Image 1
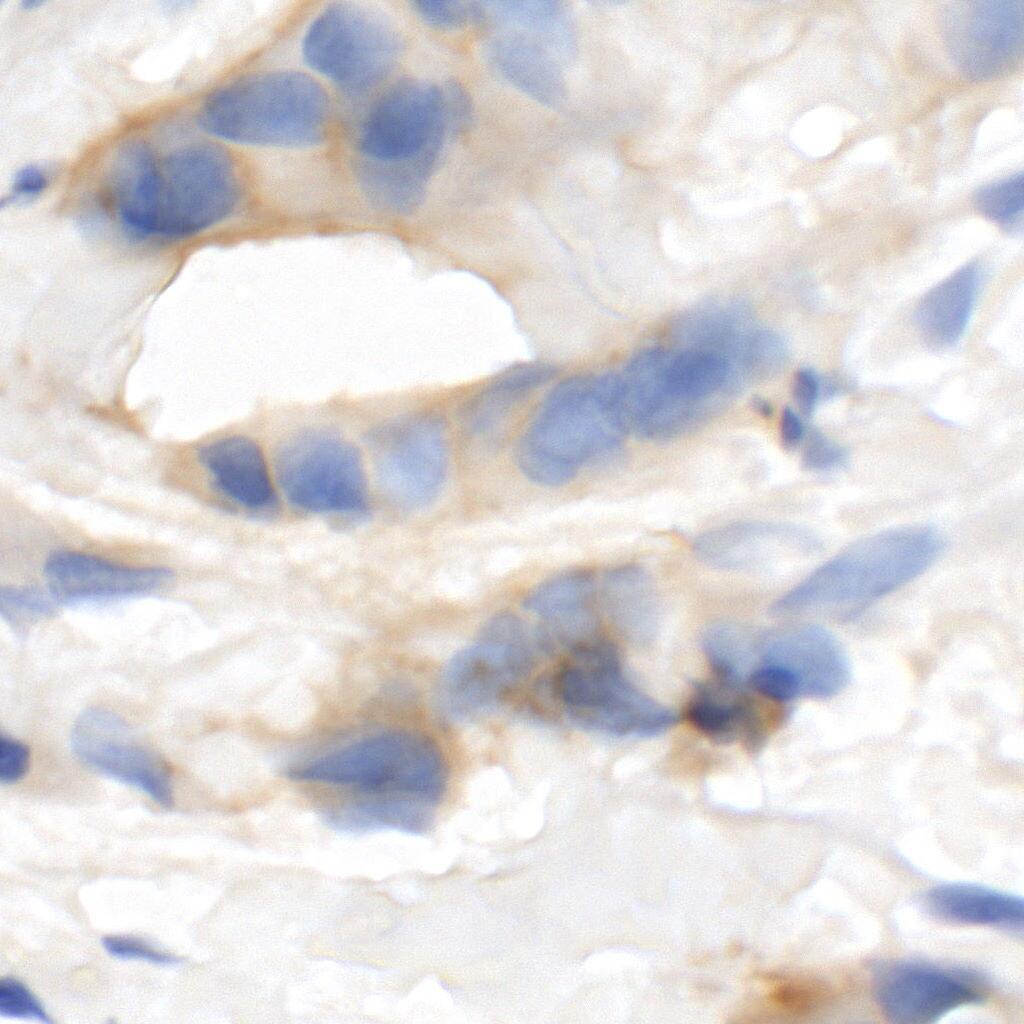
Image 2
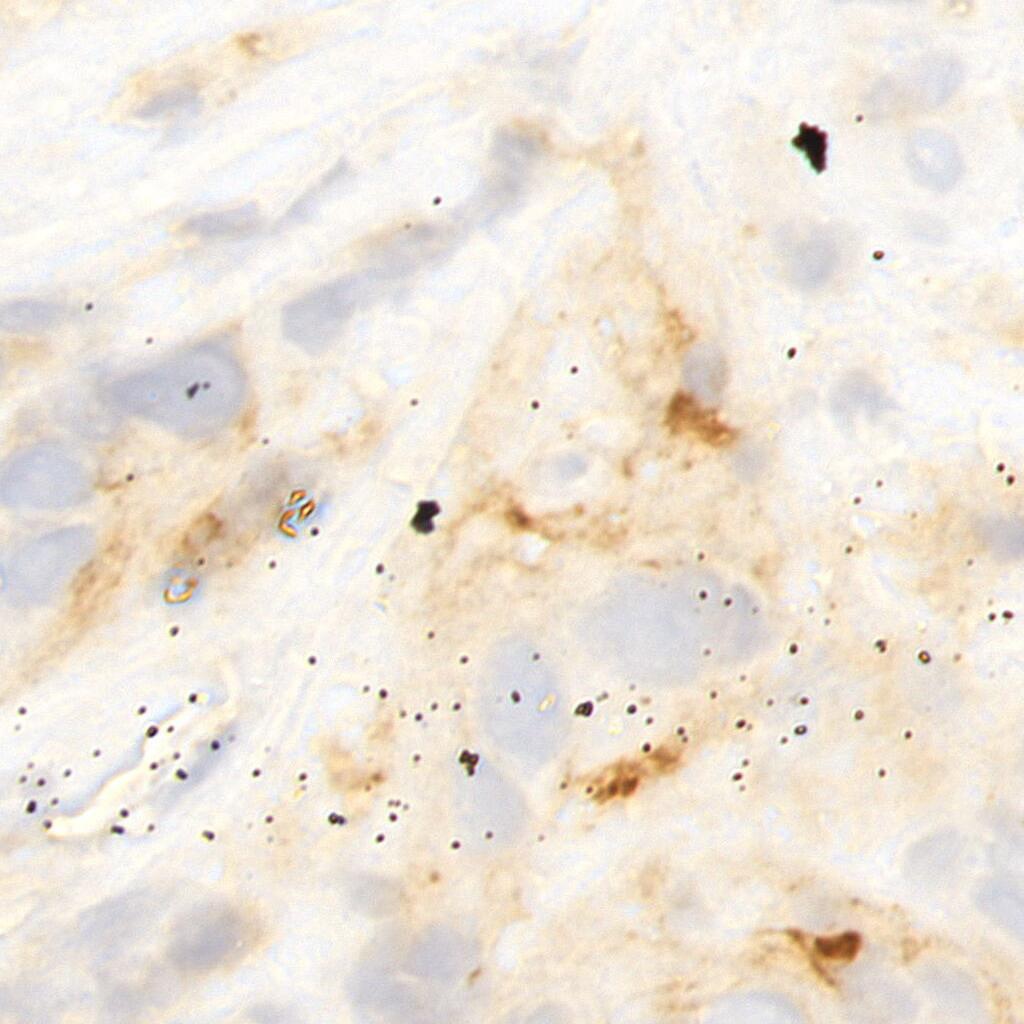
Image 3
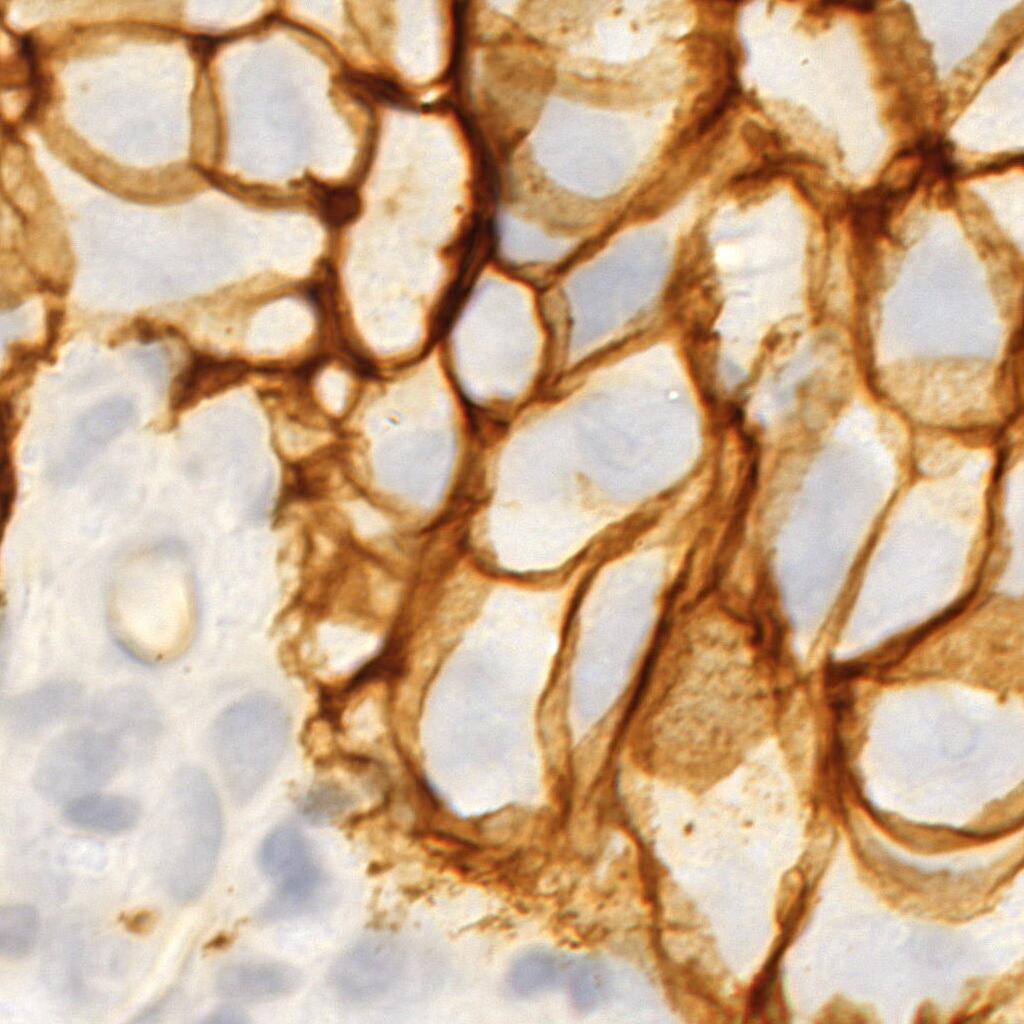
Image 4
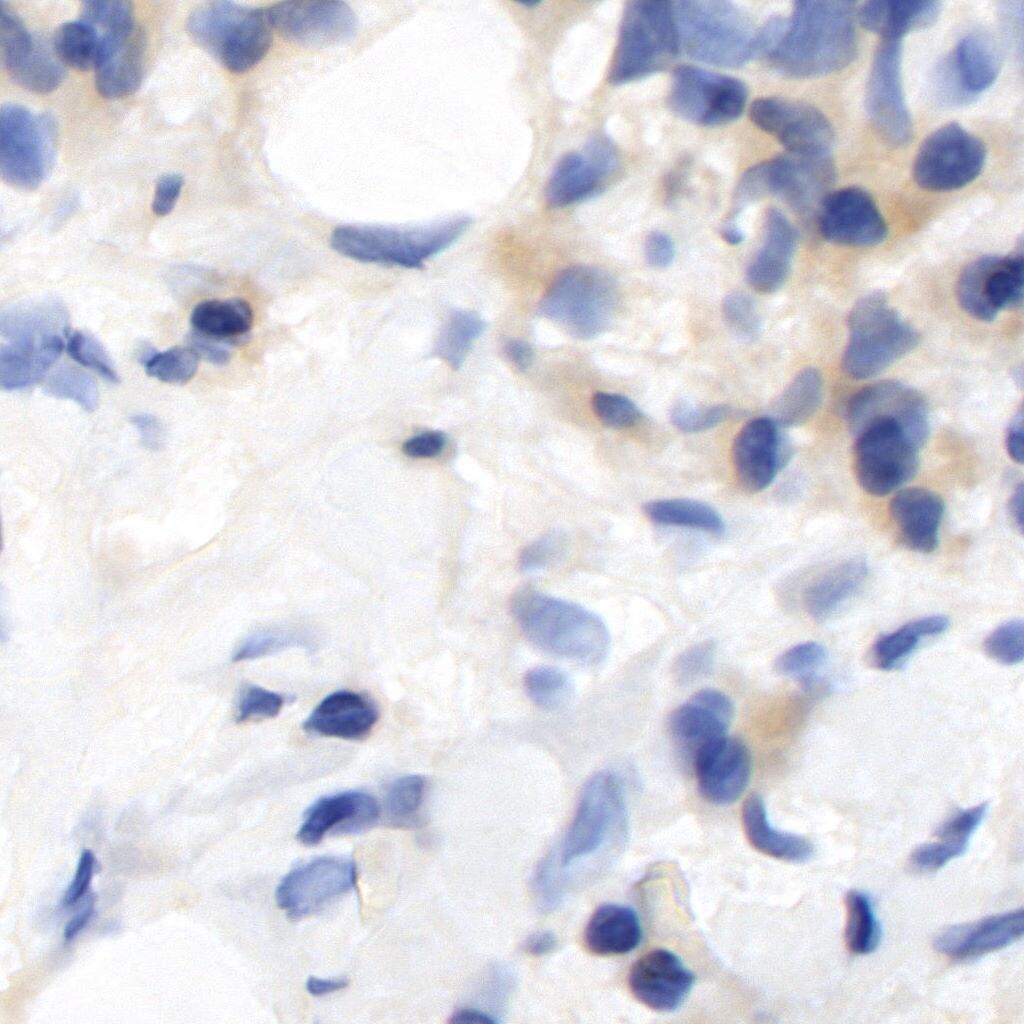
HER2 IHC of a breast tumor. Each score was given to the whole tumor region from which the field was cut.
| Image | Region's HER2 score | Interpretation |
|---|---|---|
| 1 | 1+ | negative |
| 2 | 1+ | negative |
| 3 | 3+ | positive |
| 4 | 0 | negative |